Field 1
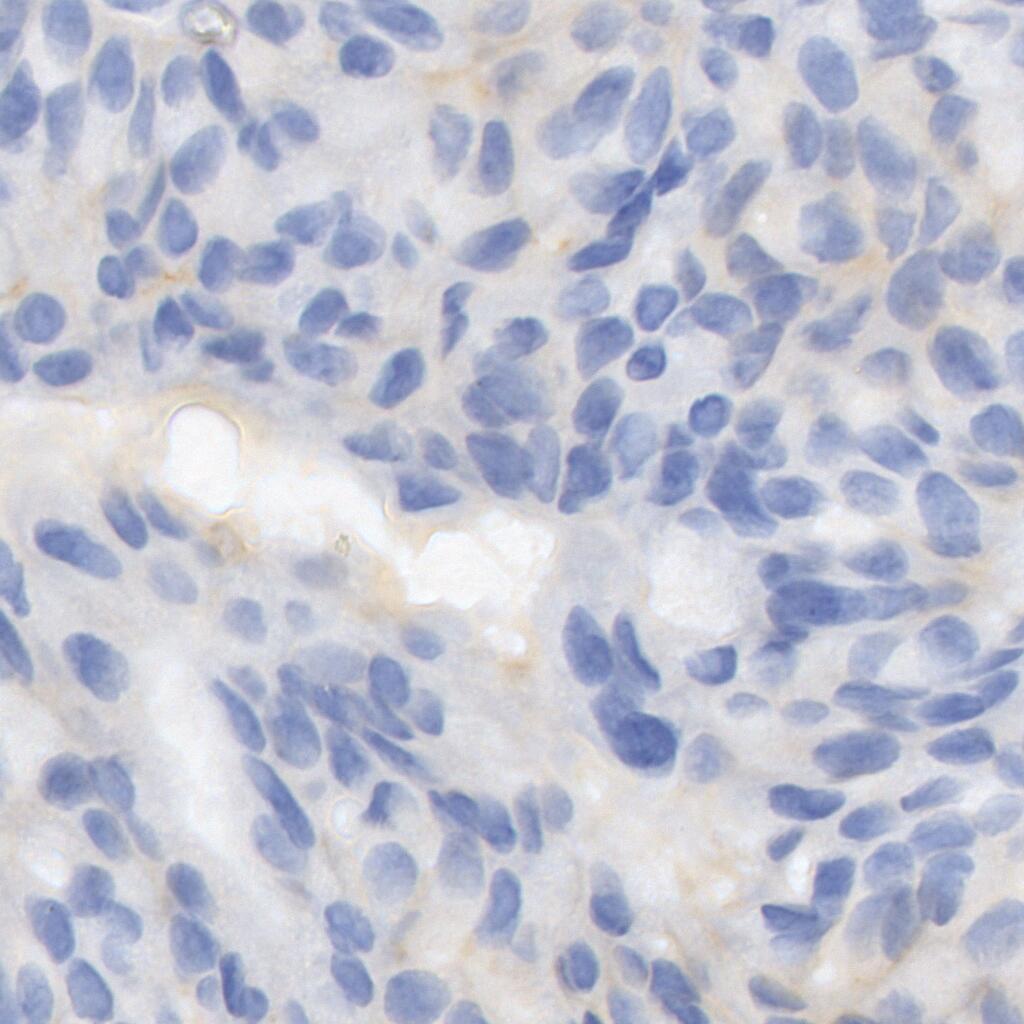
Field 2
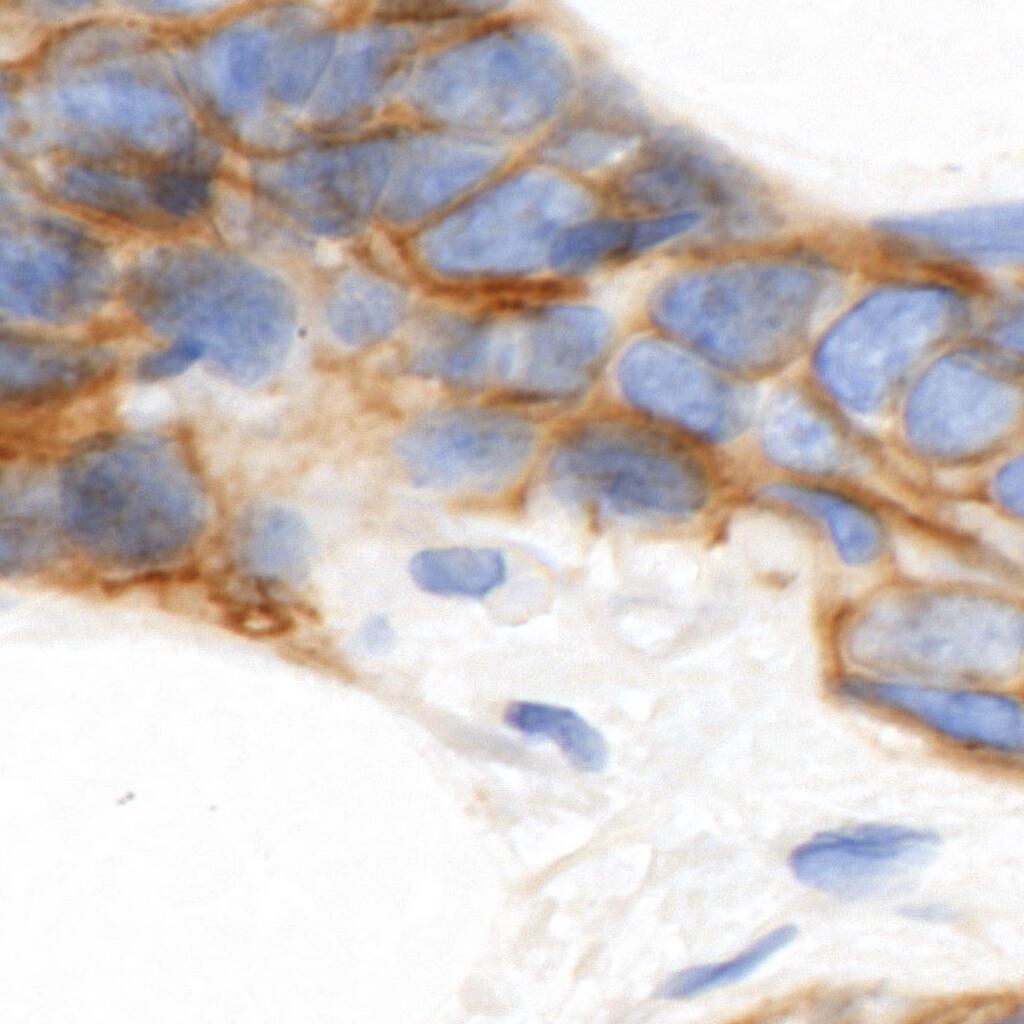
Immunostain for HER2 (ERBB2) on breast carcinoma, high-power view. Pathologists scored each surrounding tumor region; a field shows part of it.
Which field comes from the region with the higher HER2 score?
The region of Field 2 (2+) scores higher than the region of Field 1 (0).
Field 1: negative.
Field 2: equivocal.